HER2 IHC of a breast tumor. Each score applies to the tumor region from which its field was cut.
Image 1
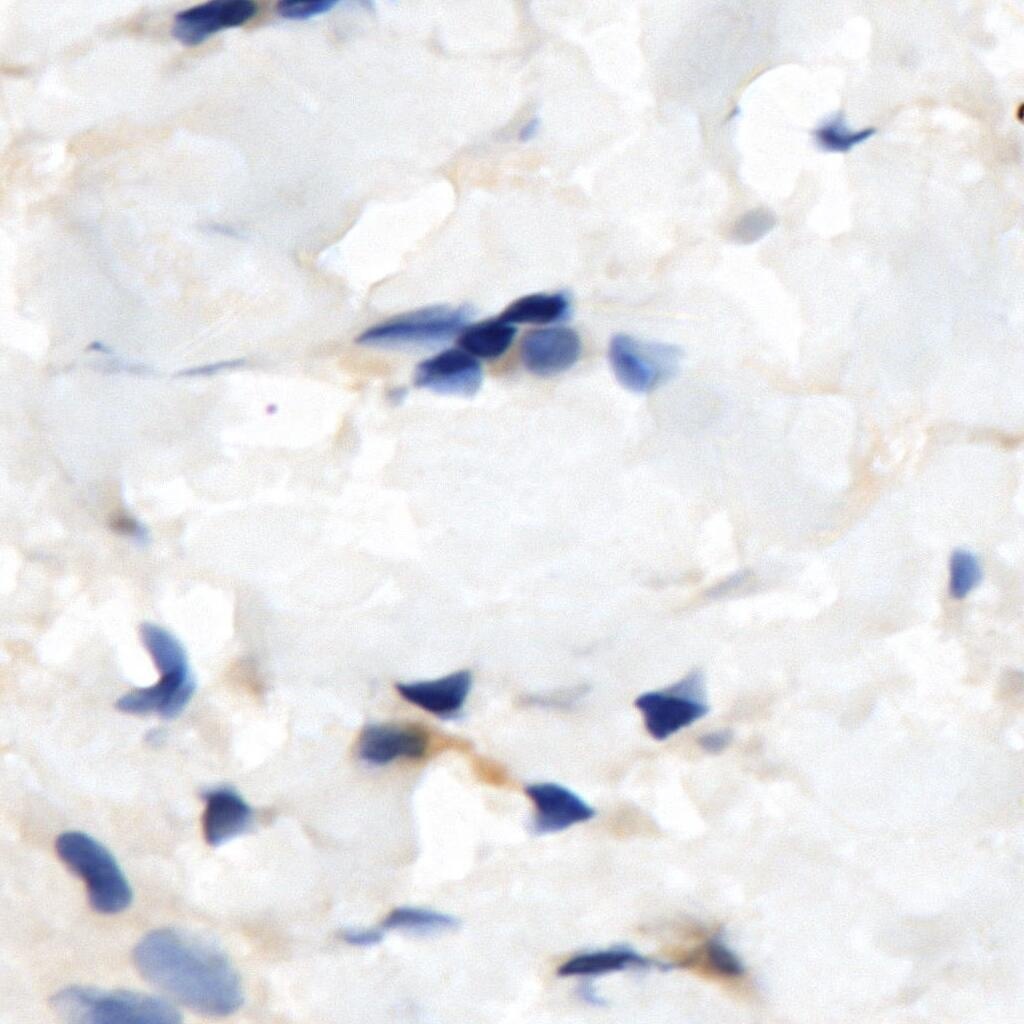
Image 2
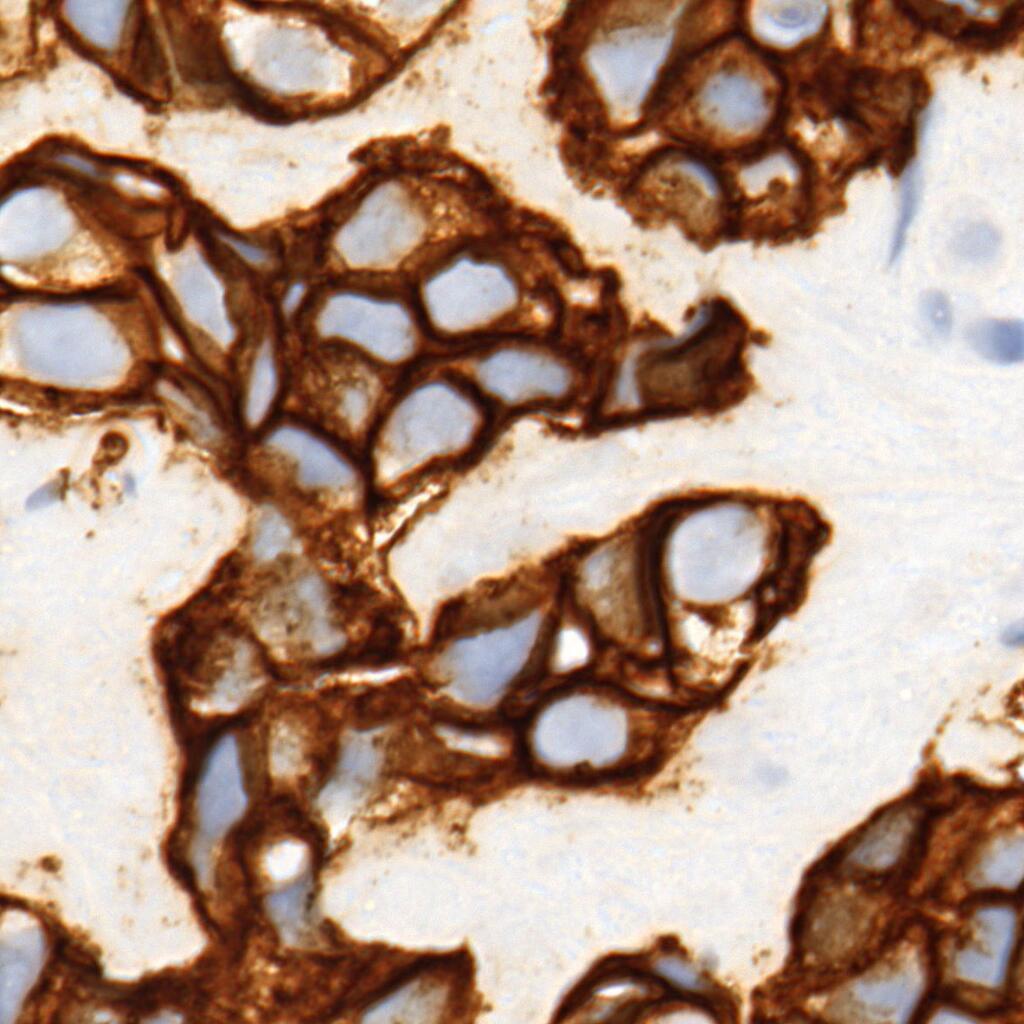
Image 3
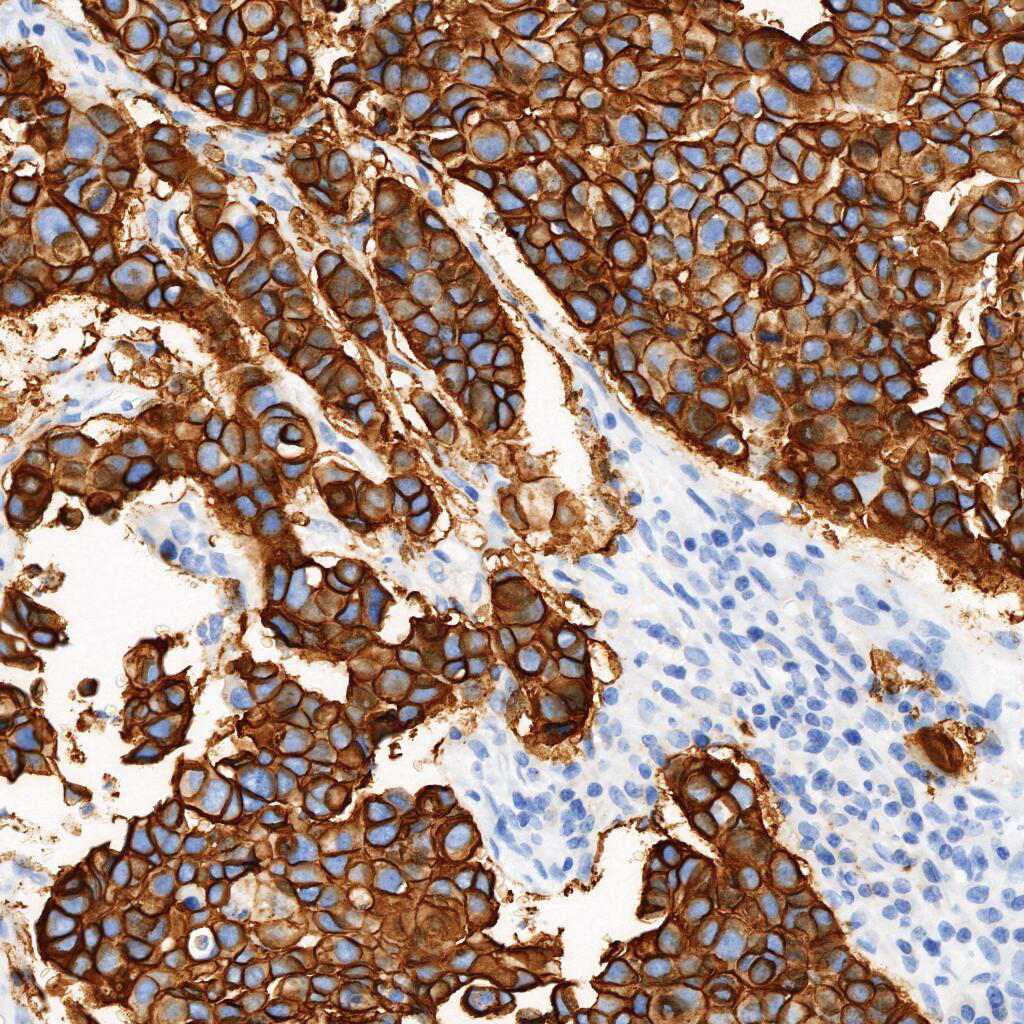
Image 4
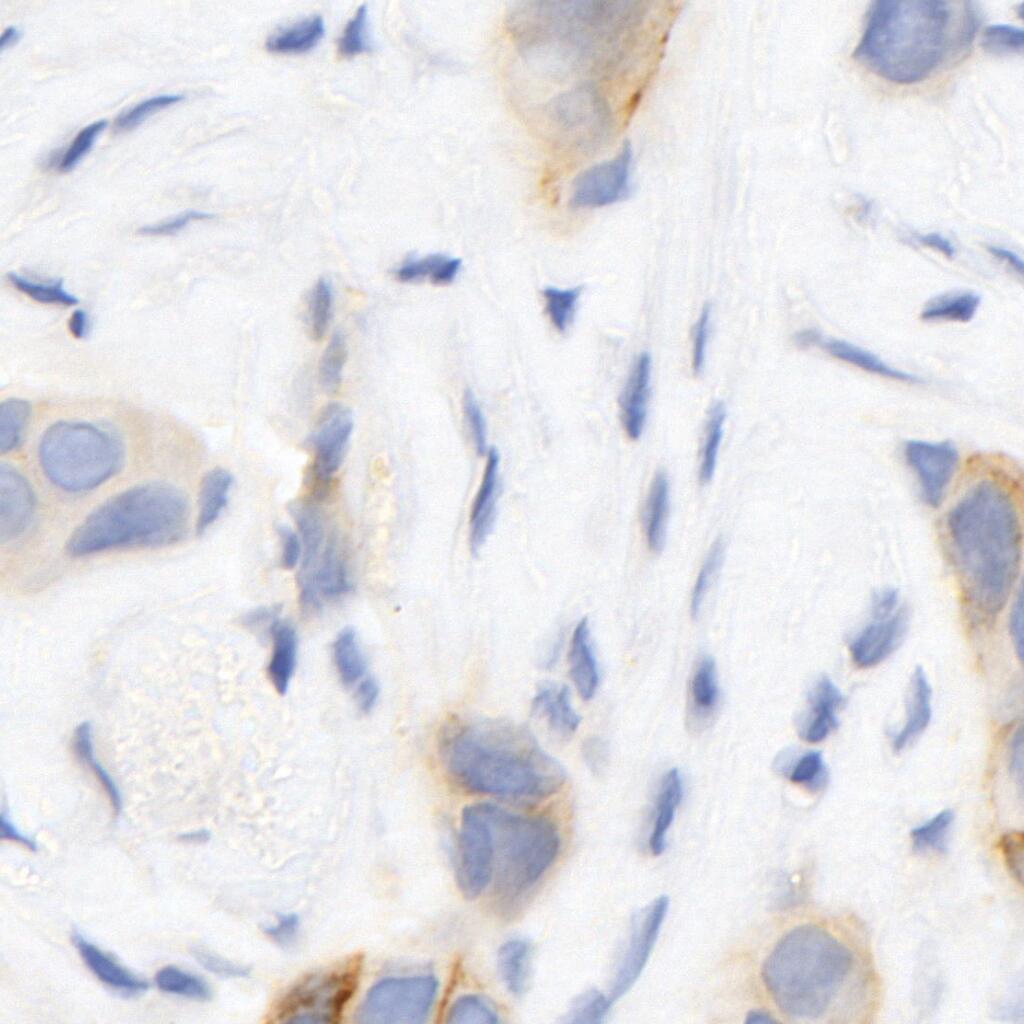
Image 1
Region's HER2 IHC score: 0, negative.
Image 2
The region is positive for HER2 by immunohistochemistry (score 3+).
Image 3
The region is positive for HER2 by immunohistochemistry (score 3+).
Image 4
The region scores 1+, which is negative.